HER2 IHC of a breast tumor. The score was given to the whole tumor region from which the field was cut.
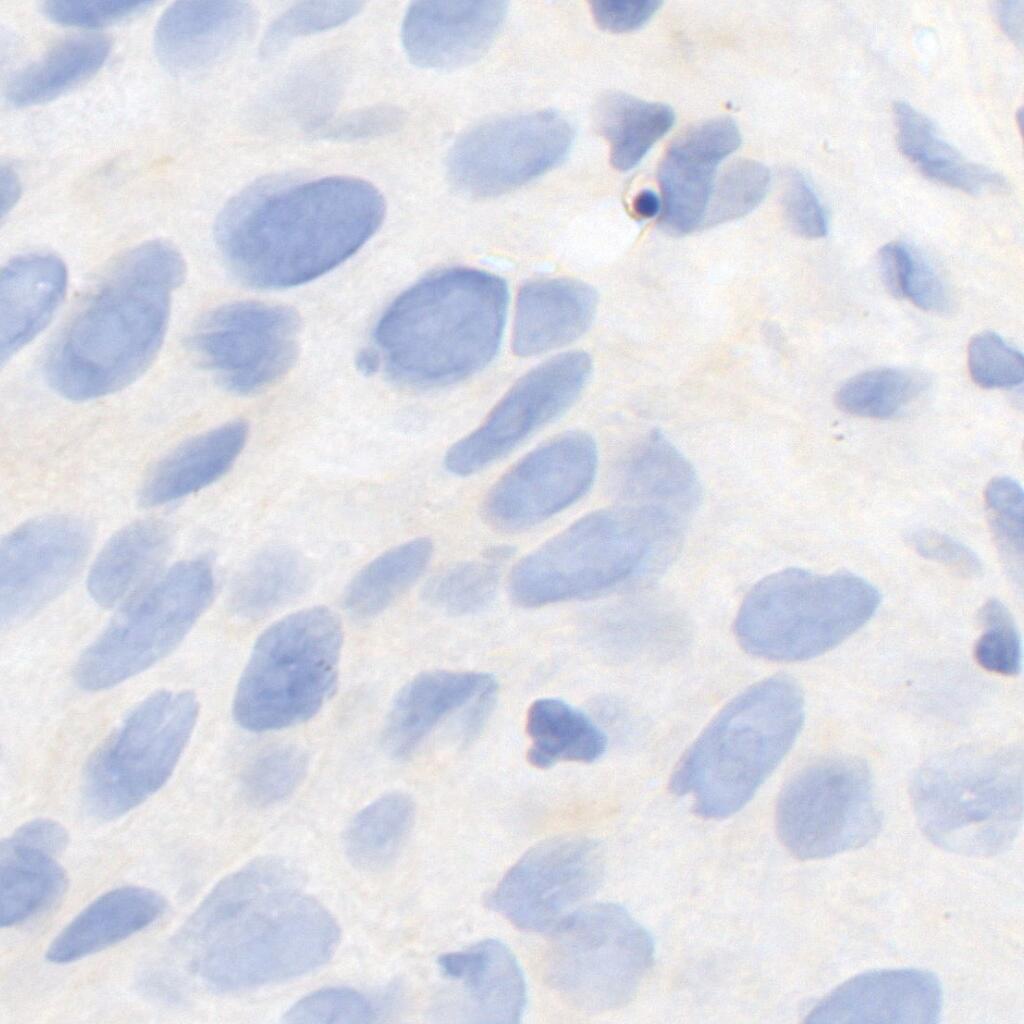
IHC score of the tumor region: 0
Interpretation: negative